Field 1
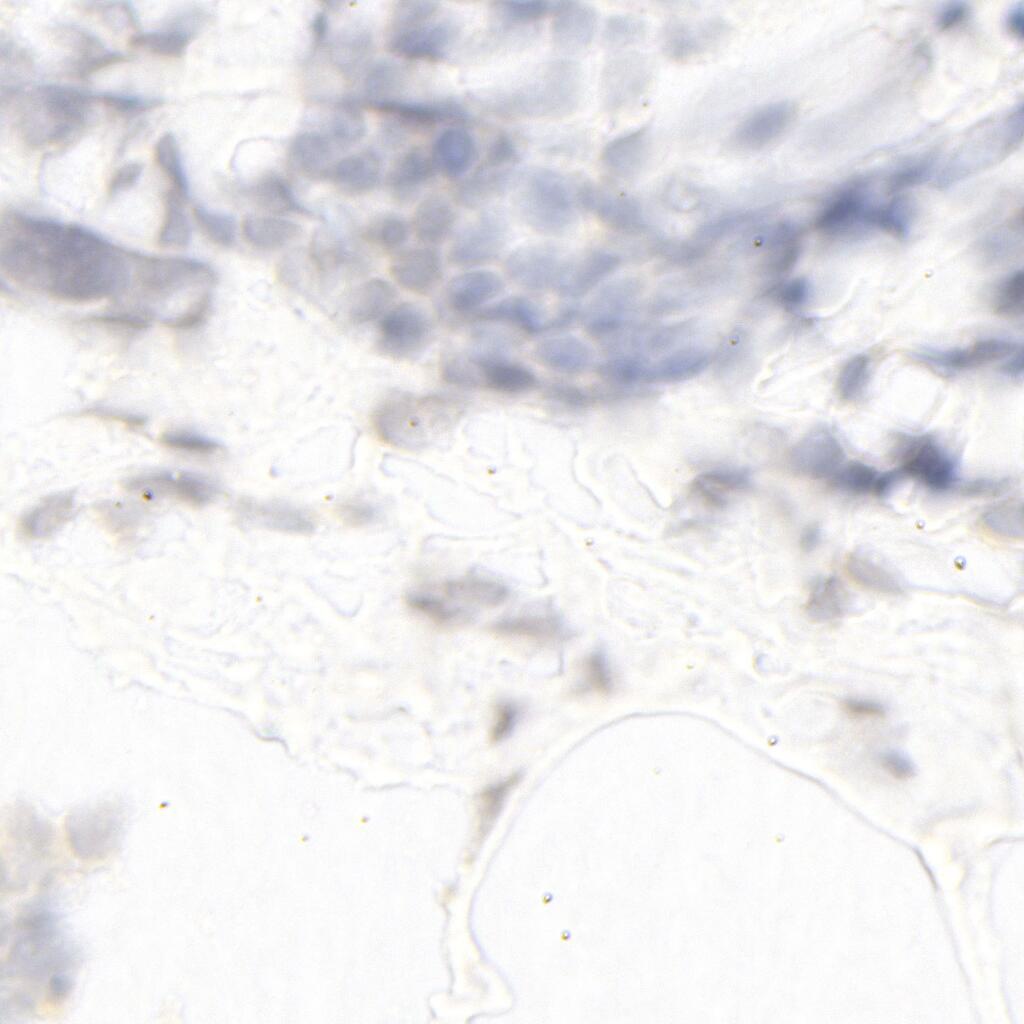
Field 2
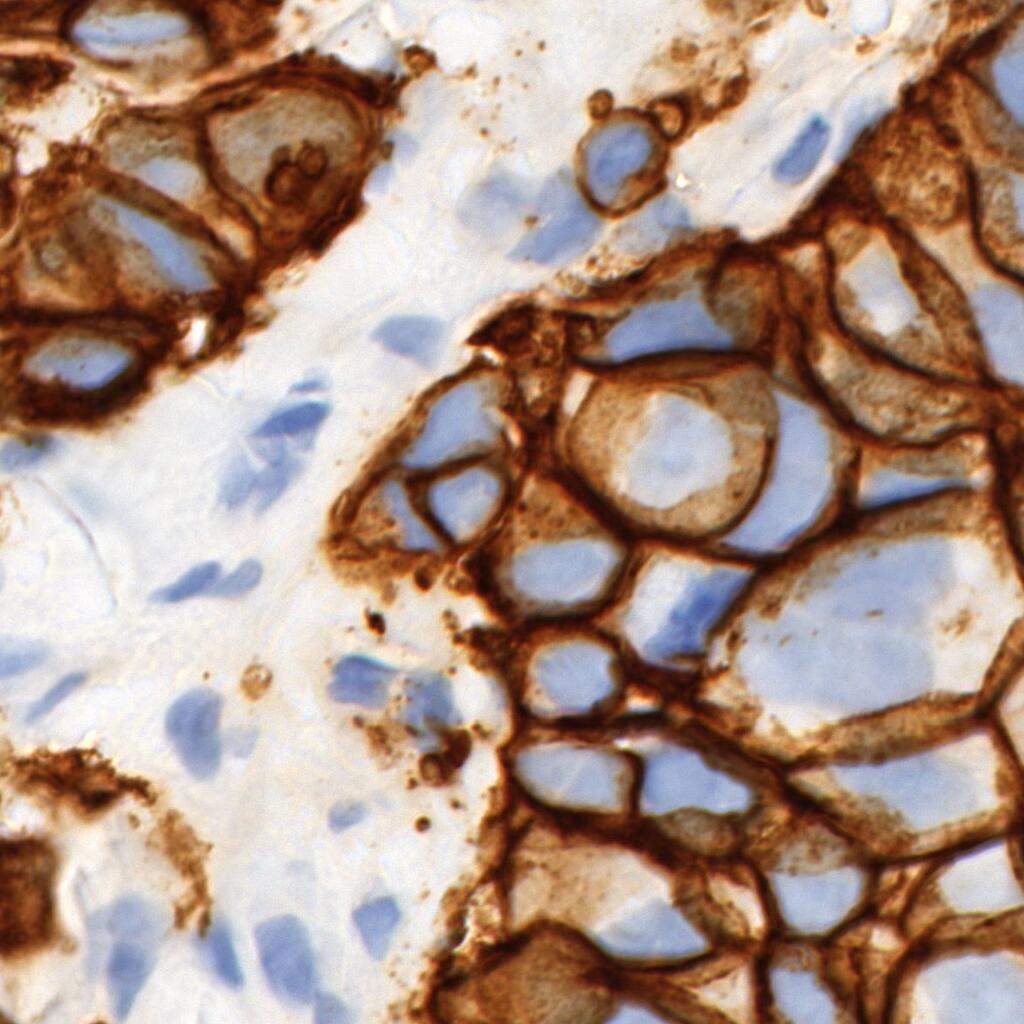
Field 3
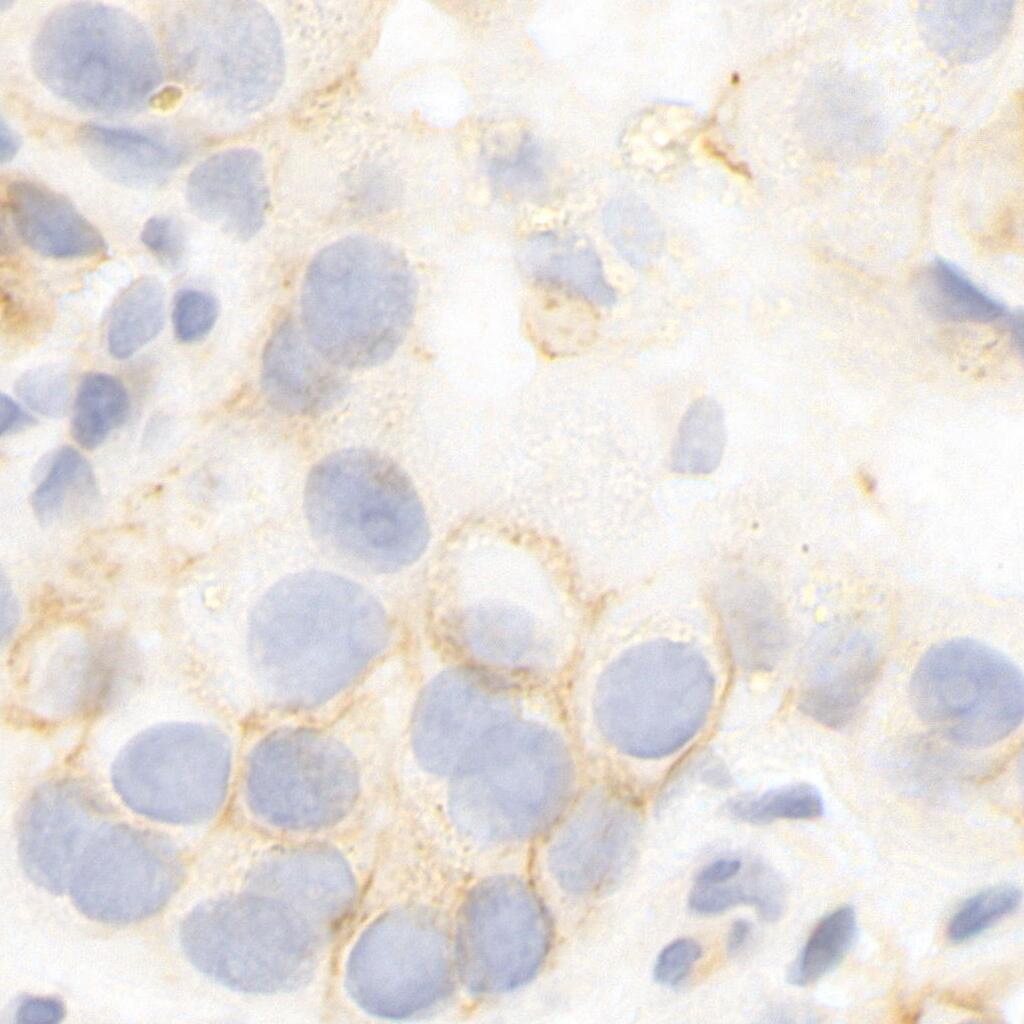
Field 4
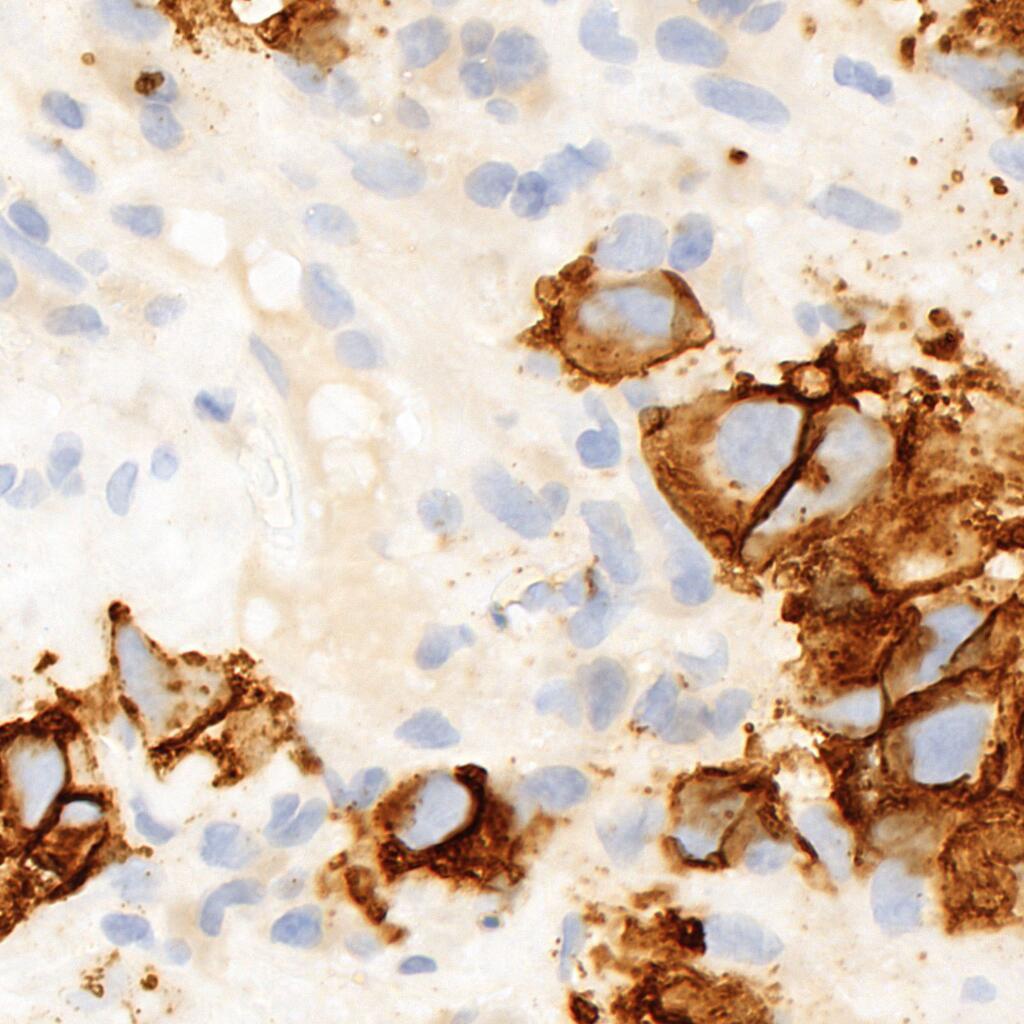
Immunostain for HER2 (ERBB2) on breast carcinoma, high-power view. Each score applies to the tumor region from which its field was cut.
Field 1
HER2 score of the region: 0
Interpretation: negative
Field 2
IHC score of the tumor region: 3+
Interpretation: positive
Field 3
HER2 score of the region: 1+
Interpretation: negative
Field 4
HER2 score of the region: 3+
Interpretation: positive